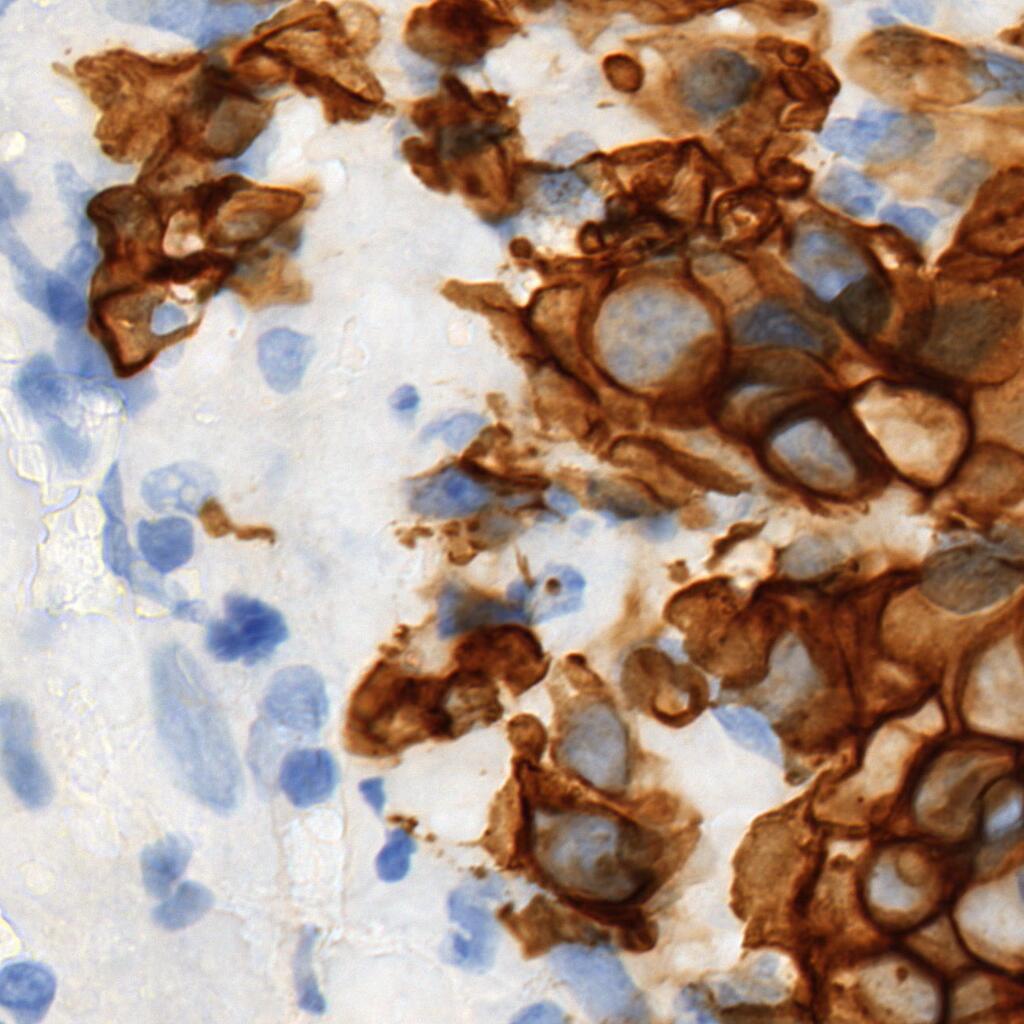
HER2 IHC of a breast tumor.
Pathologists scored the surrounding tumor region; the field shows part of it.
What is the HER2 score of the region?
HER2 score of the region: 3+, positive.